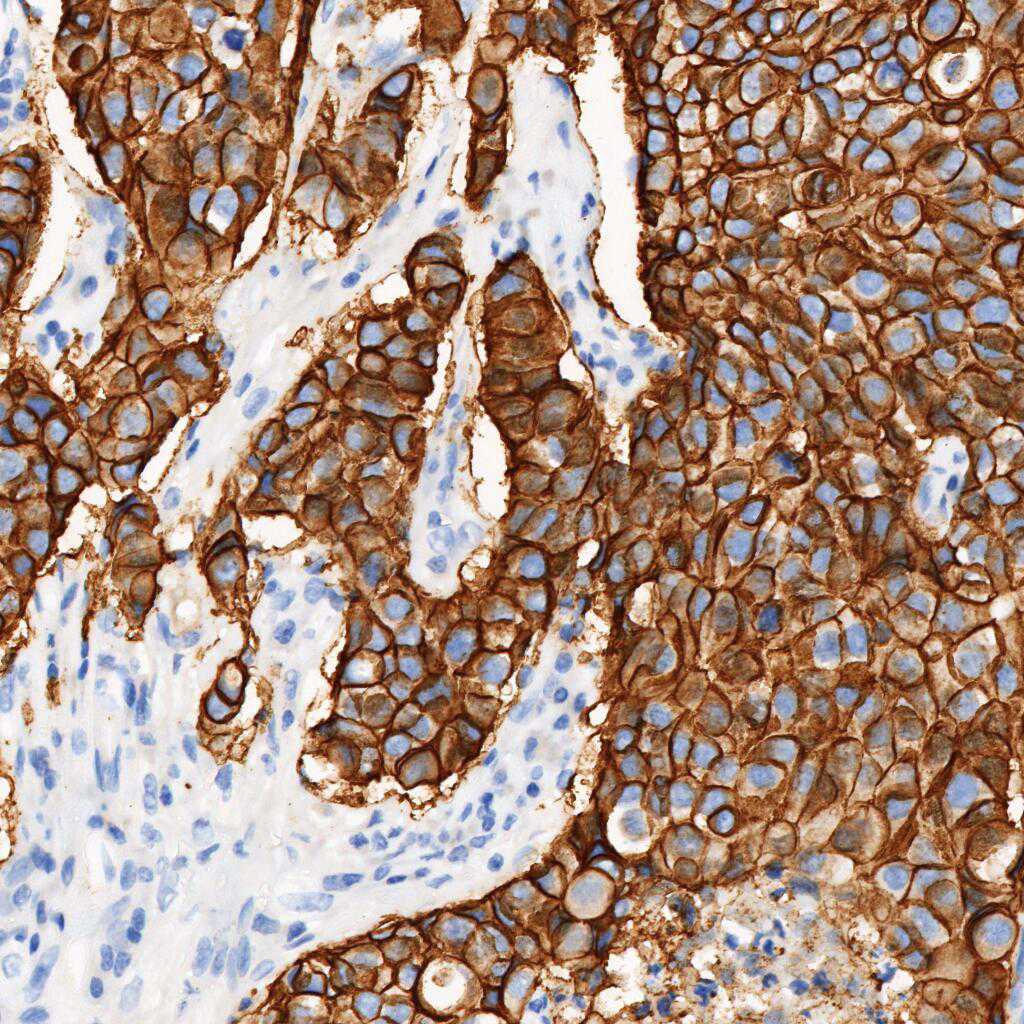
Breast cancer tissue stained for HER2.
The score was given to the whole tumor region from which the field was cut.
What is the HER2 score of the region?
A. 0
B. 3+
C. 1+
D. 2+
B. 3+